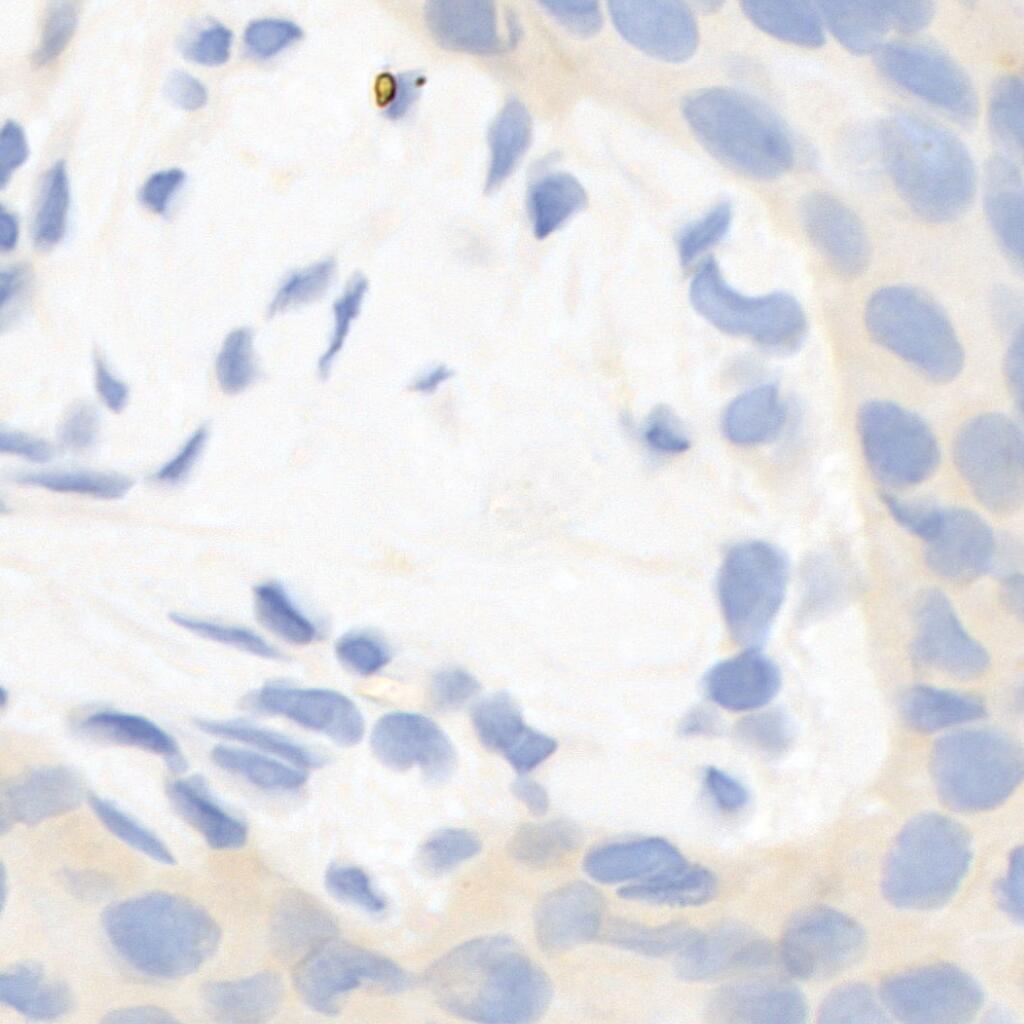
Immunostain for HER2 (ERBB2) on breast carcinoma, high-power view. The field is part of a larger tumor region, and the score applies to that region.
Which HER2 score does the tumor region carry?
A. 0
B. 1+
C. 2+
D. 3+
A. 0